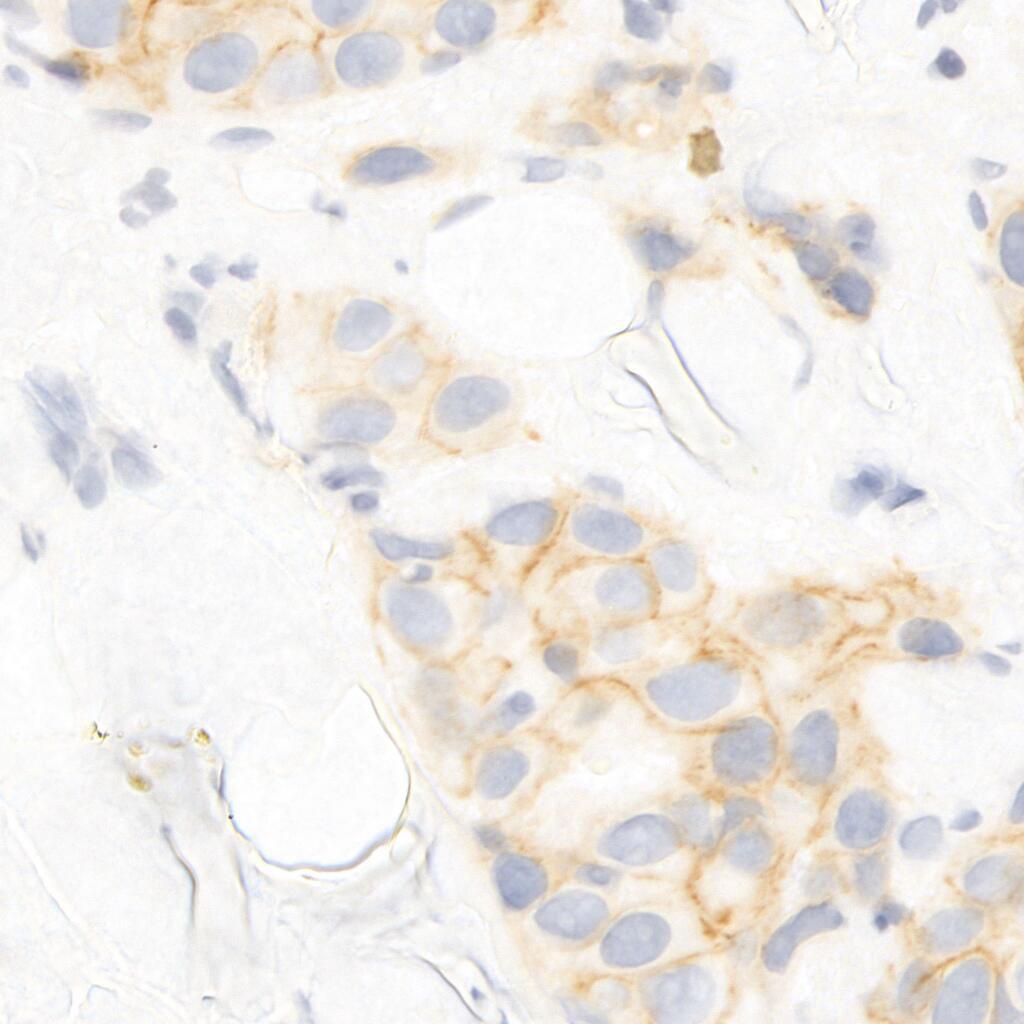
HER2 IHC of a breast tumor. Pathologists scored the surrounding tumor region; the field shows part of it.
IHC score of the tumor region: 1+
Interpretation: negative